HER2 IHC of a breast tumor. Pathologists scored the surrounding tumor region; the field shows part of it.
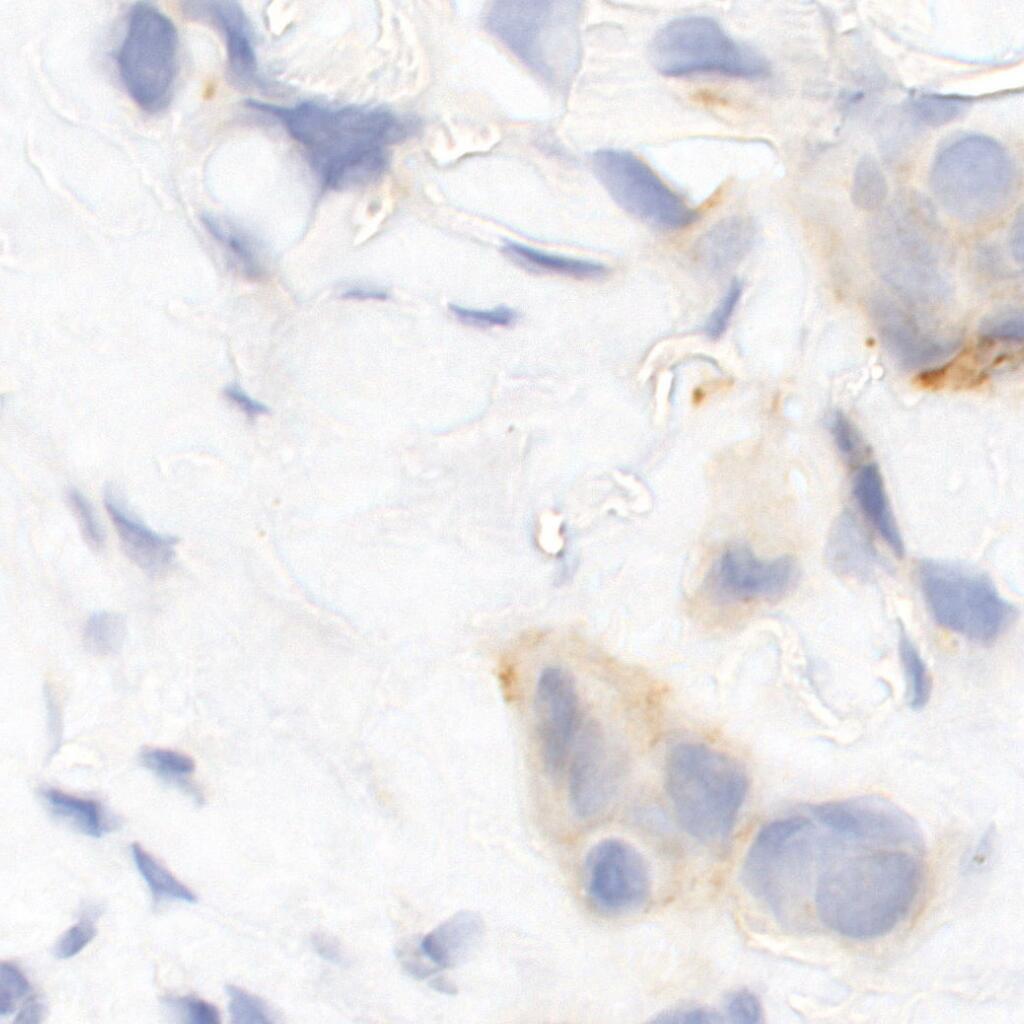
IHC score of the tumor region: 1+
Interpretation: negative